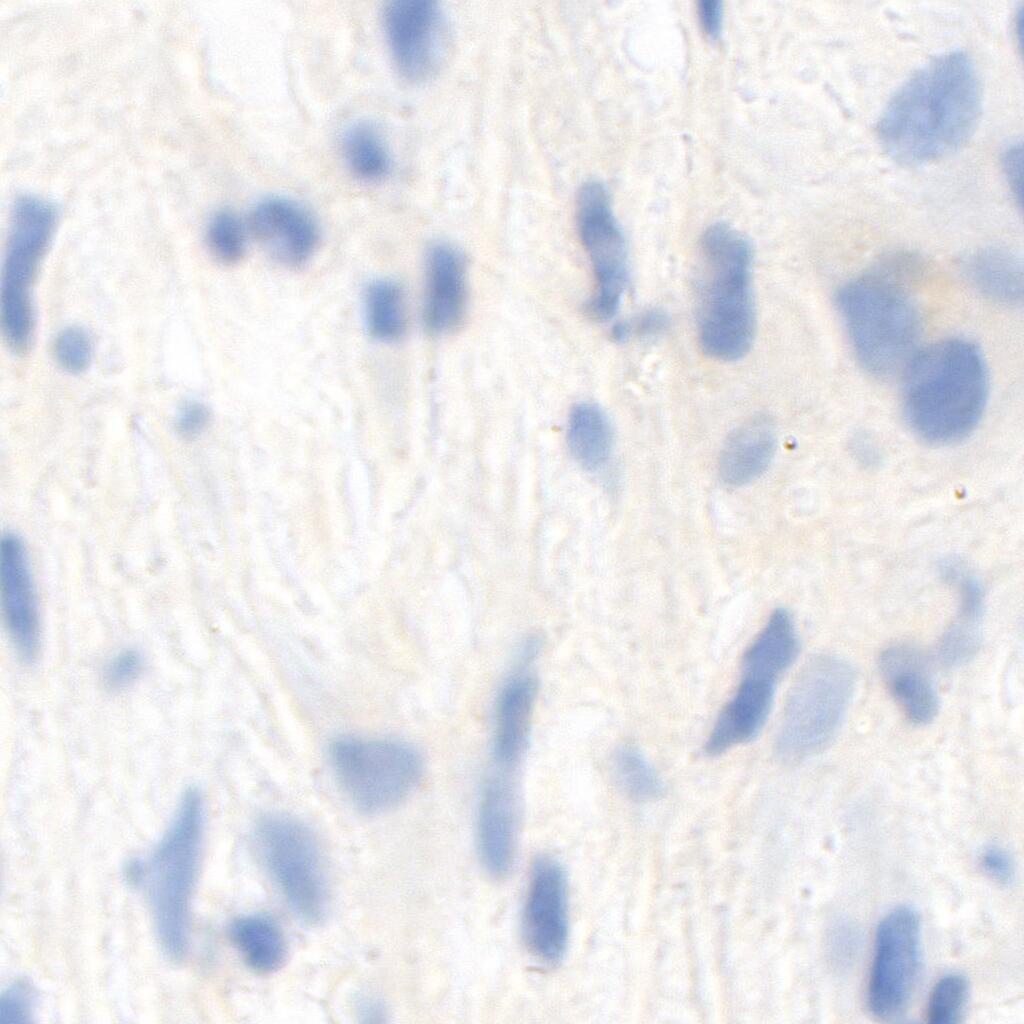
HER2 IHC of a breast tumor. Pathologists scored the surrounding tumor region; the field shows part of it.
IHC score of the tumor region: 0
Interpretation: negative